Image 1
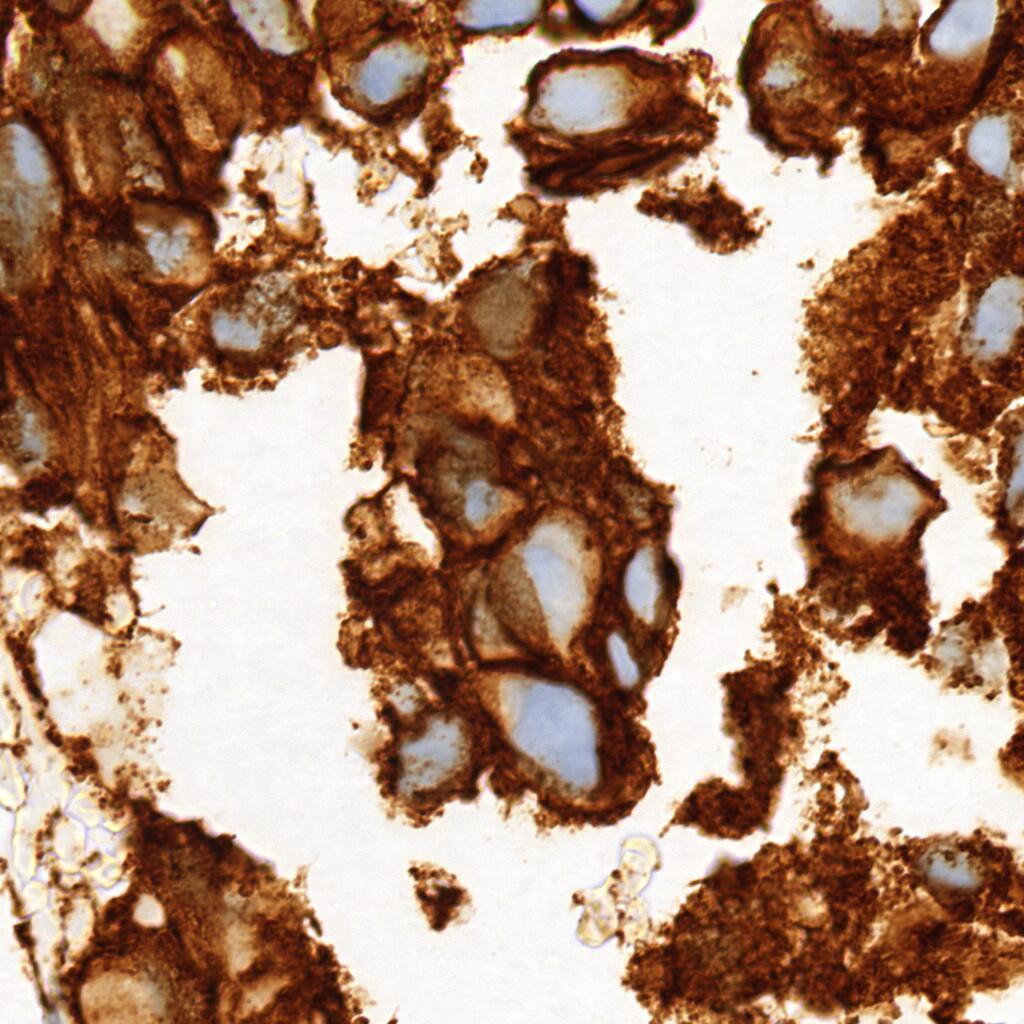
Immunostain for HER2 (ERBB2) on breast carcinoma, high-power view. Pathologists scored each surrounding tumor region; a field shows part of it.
IHC score of the tumor region: 3+ (positive).
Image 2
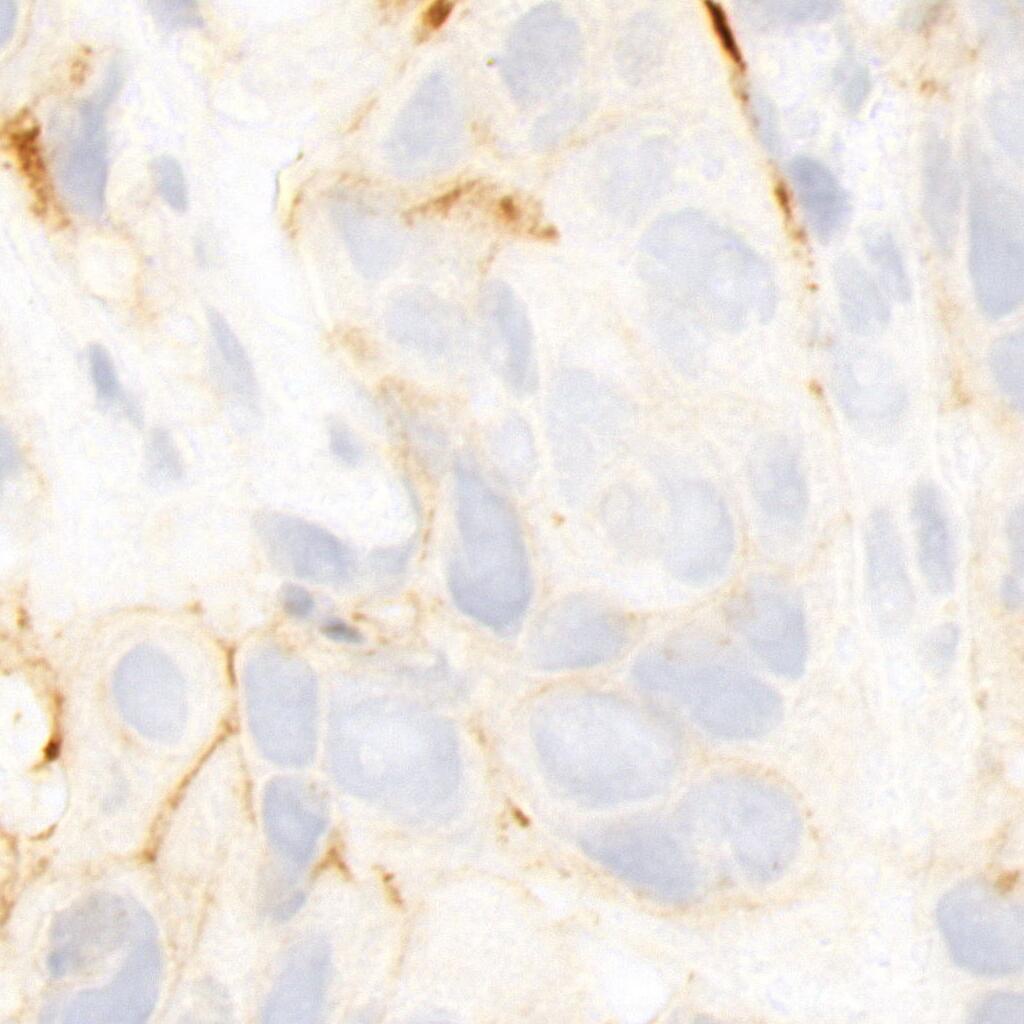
HER2 score of the region: 1+, negative. This score means faint or weak, incomplete membrane staining.
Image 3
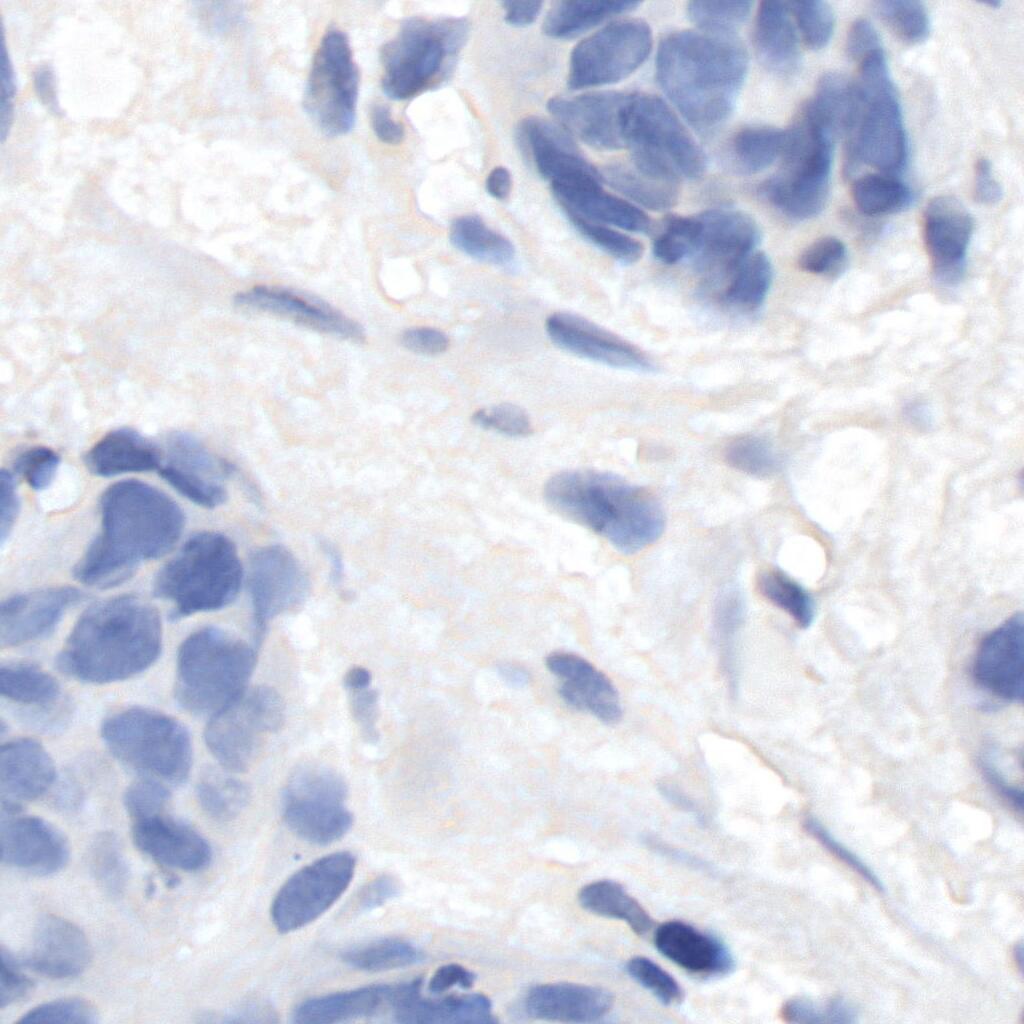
Region's HER2 IHC score: 0, negative.